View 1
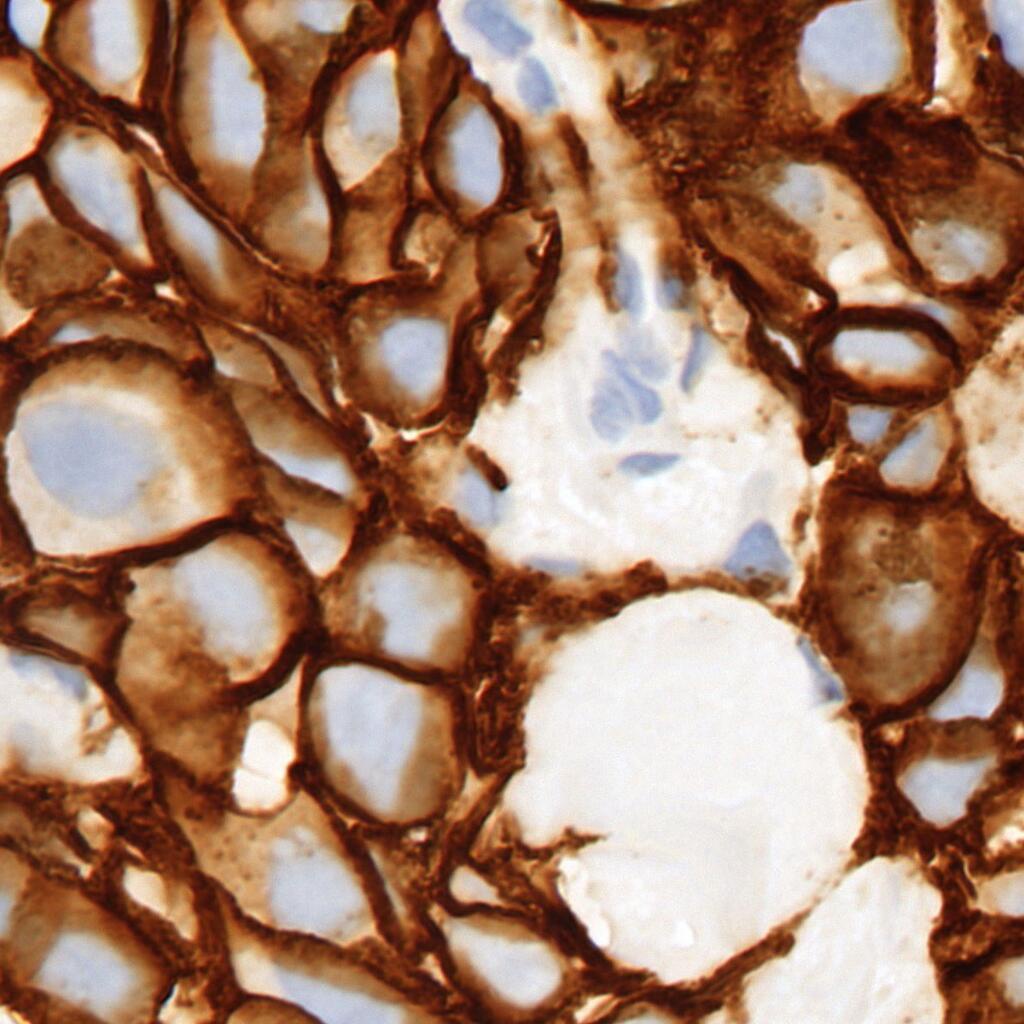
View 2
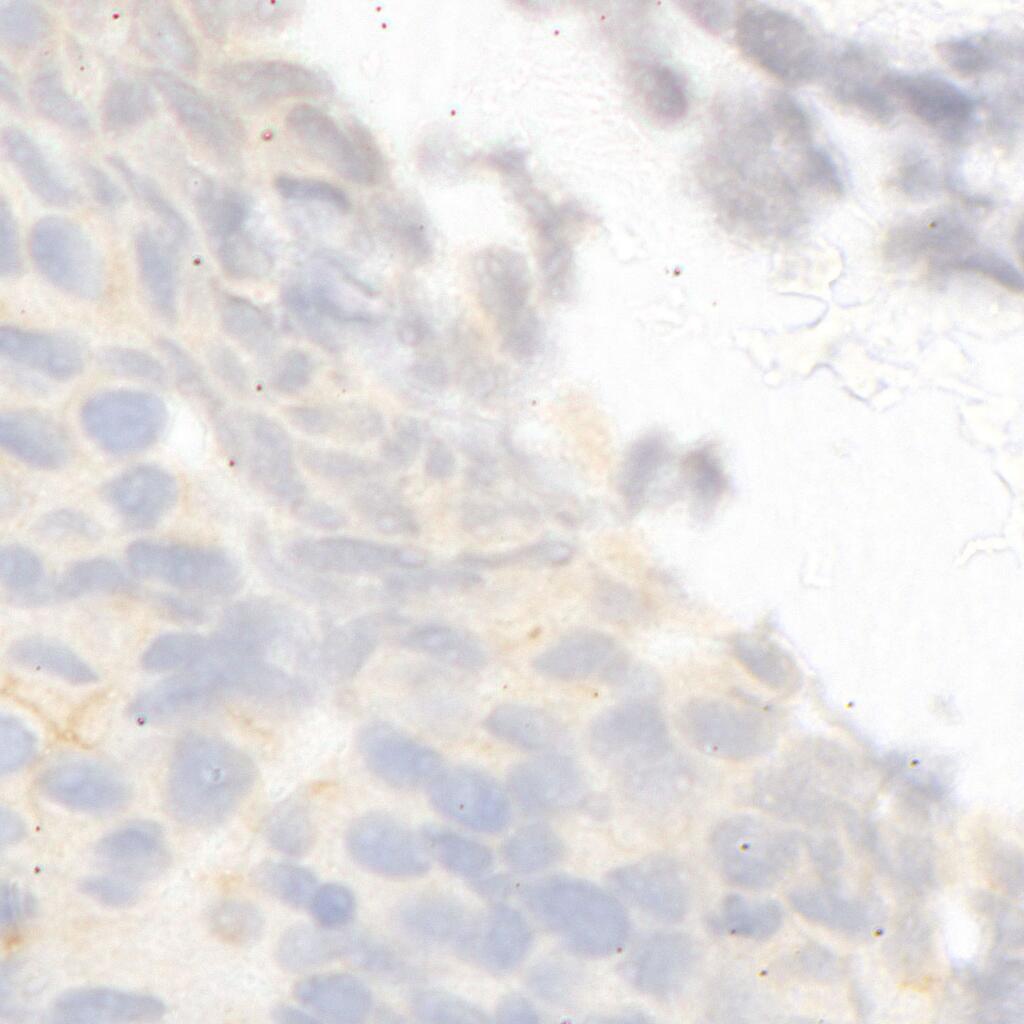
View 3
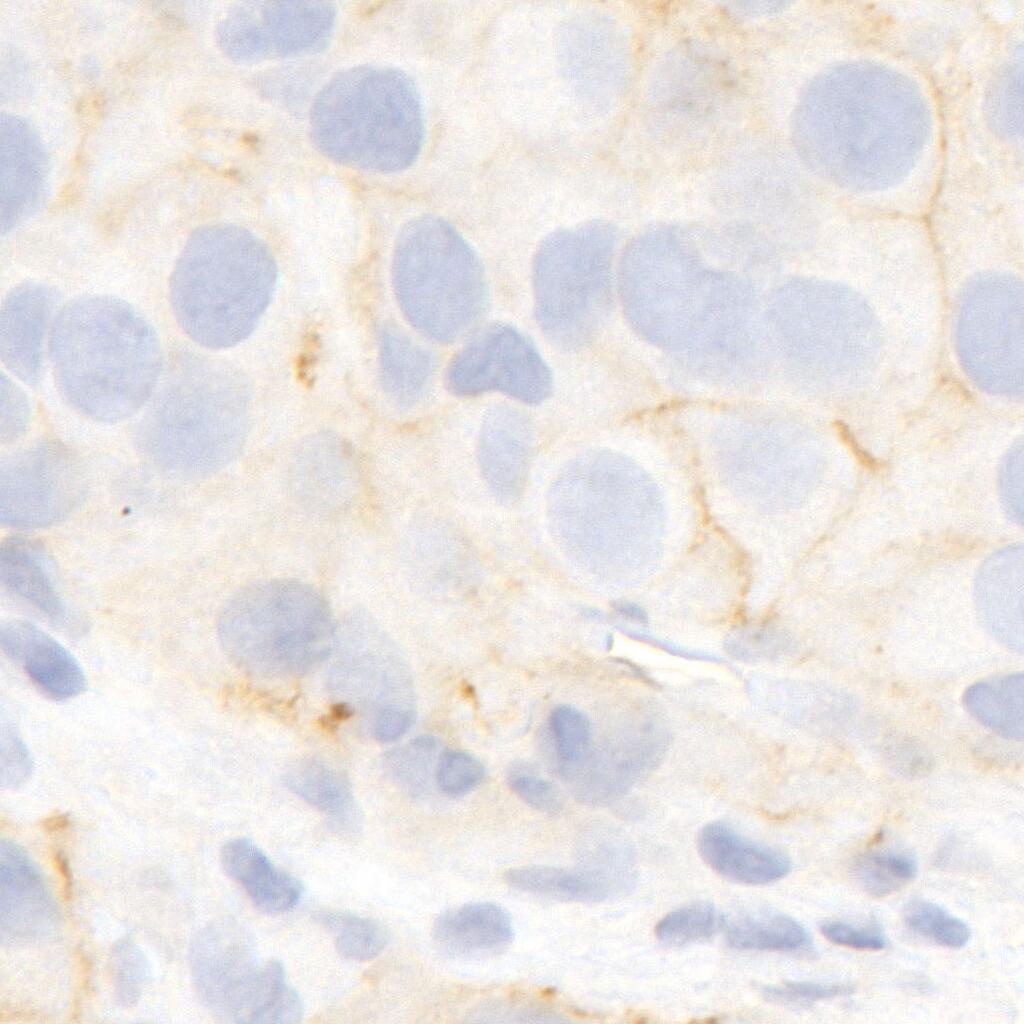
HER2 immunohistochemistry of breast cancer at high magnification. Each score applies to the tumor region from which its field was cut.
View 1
Region's HER2 IHC score: 3+, positive.
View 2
The region is negative for HER2 by immunohistochemistry (score 0).
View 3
IHC score of the tumor region: 1+, negative. This score means faint or weak, incomplete membrane staining.